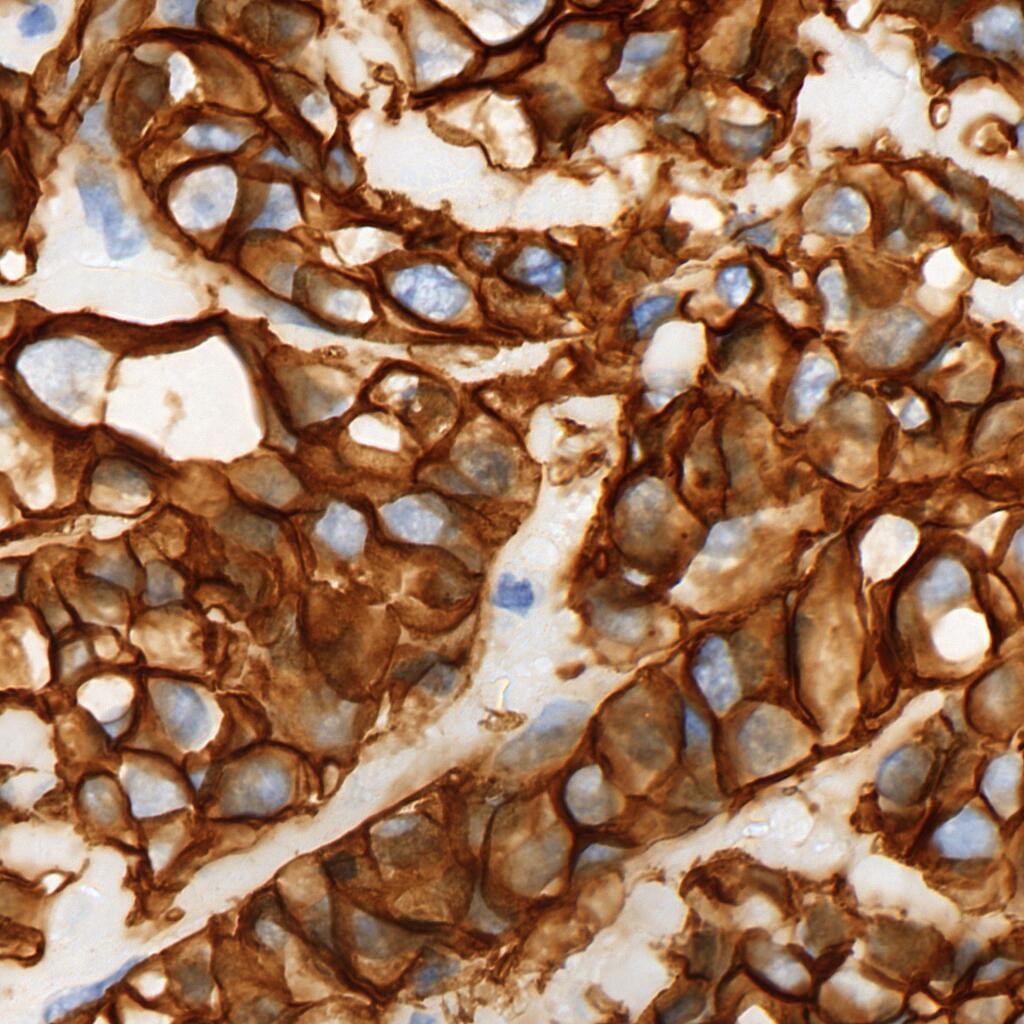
HER2 immunohistochemistry of breast cancer at high magnification.
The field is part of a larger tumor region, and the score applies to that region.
The region scores 3+, a score defined as intense, complete circumferential membrane staining in over 10% of tumor cells. The result is positive.